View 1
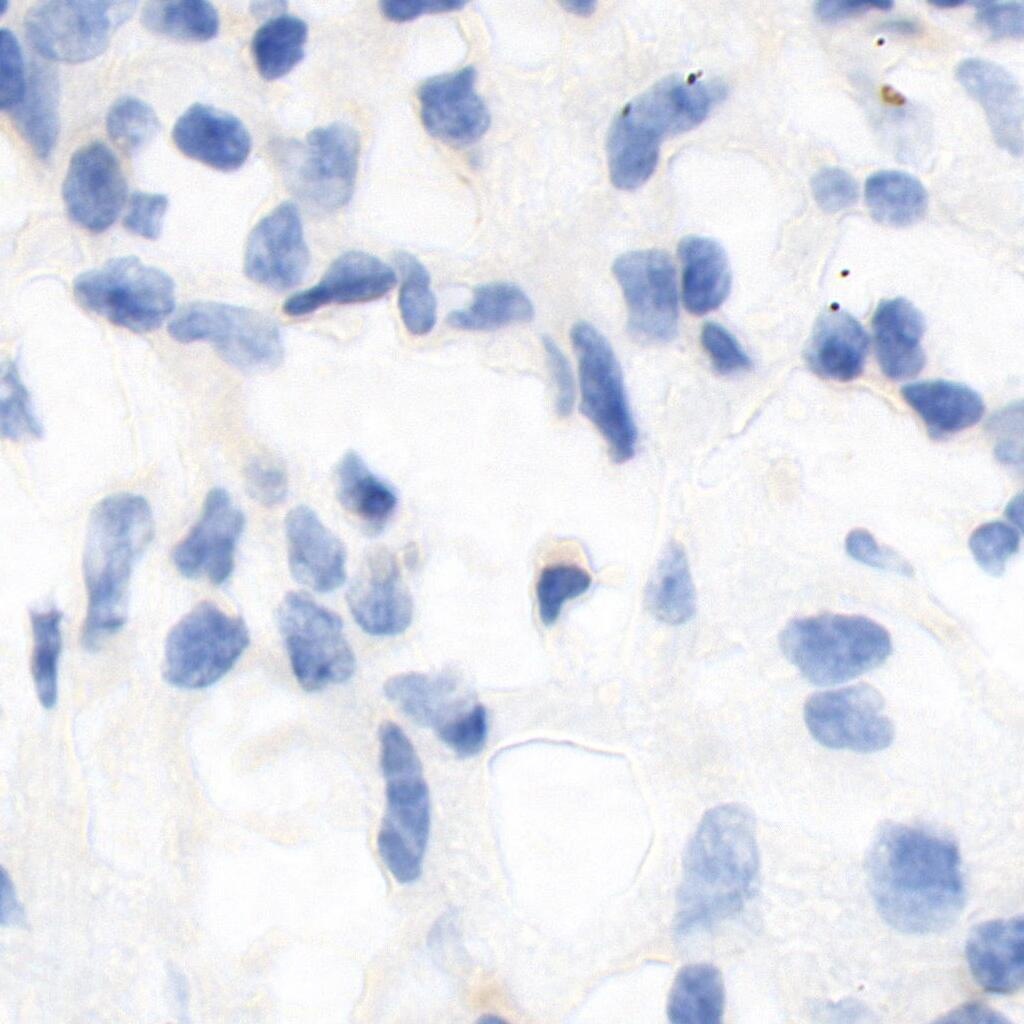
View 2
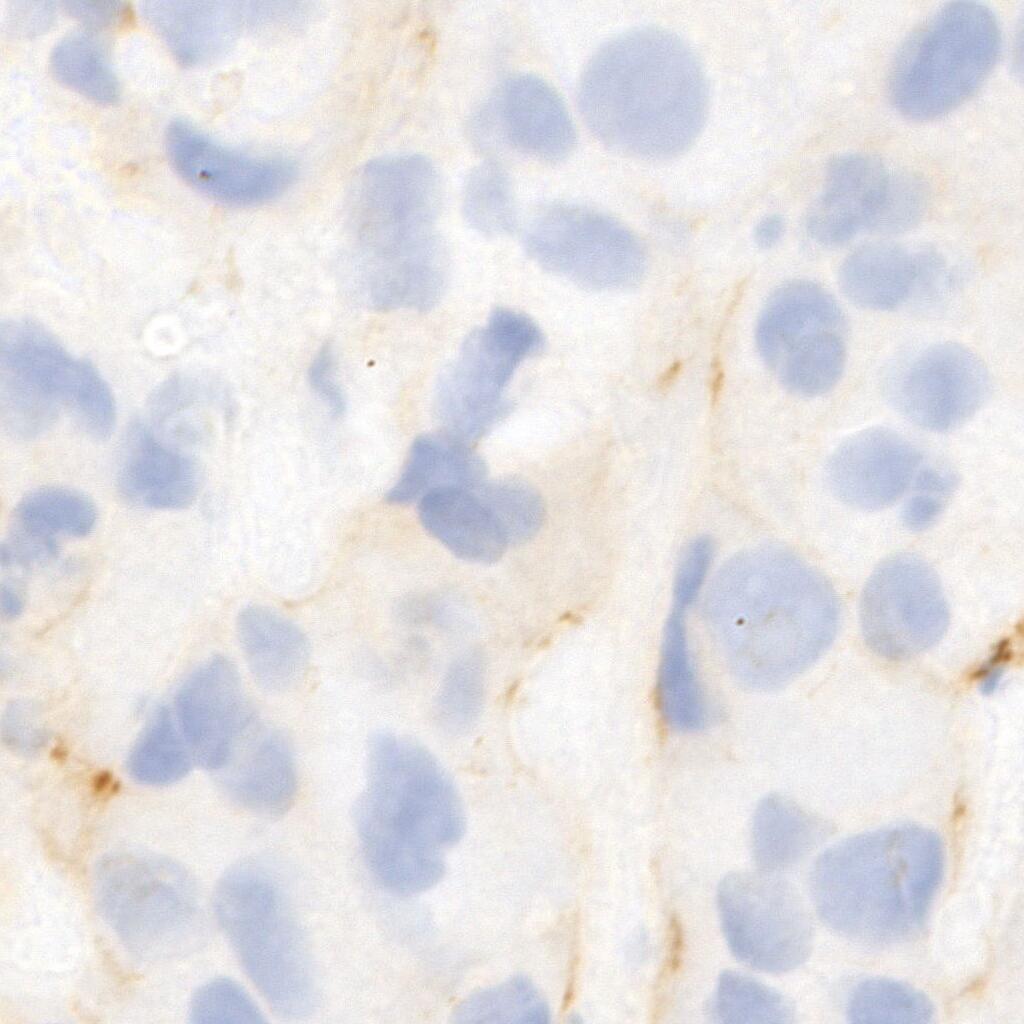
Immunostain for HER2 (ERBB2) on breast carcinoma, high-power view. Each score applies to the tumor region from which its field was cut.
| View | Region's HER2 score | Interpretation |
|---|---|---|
| 1 | 0 | negative |
| 2 | 1+ | negative |